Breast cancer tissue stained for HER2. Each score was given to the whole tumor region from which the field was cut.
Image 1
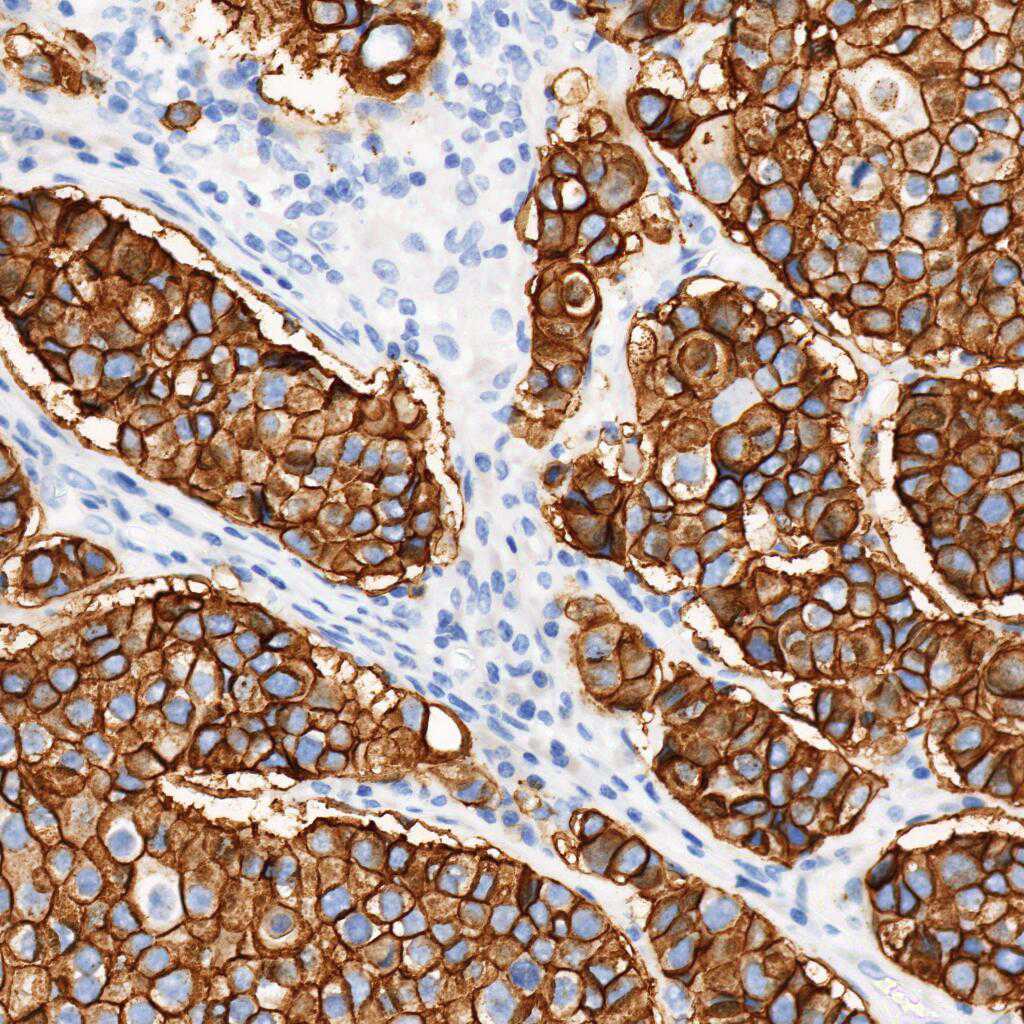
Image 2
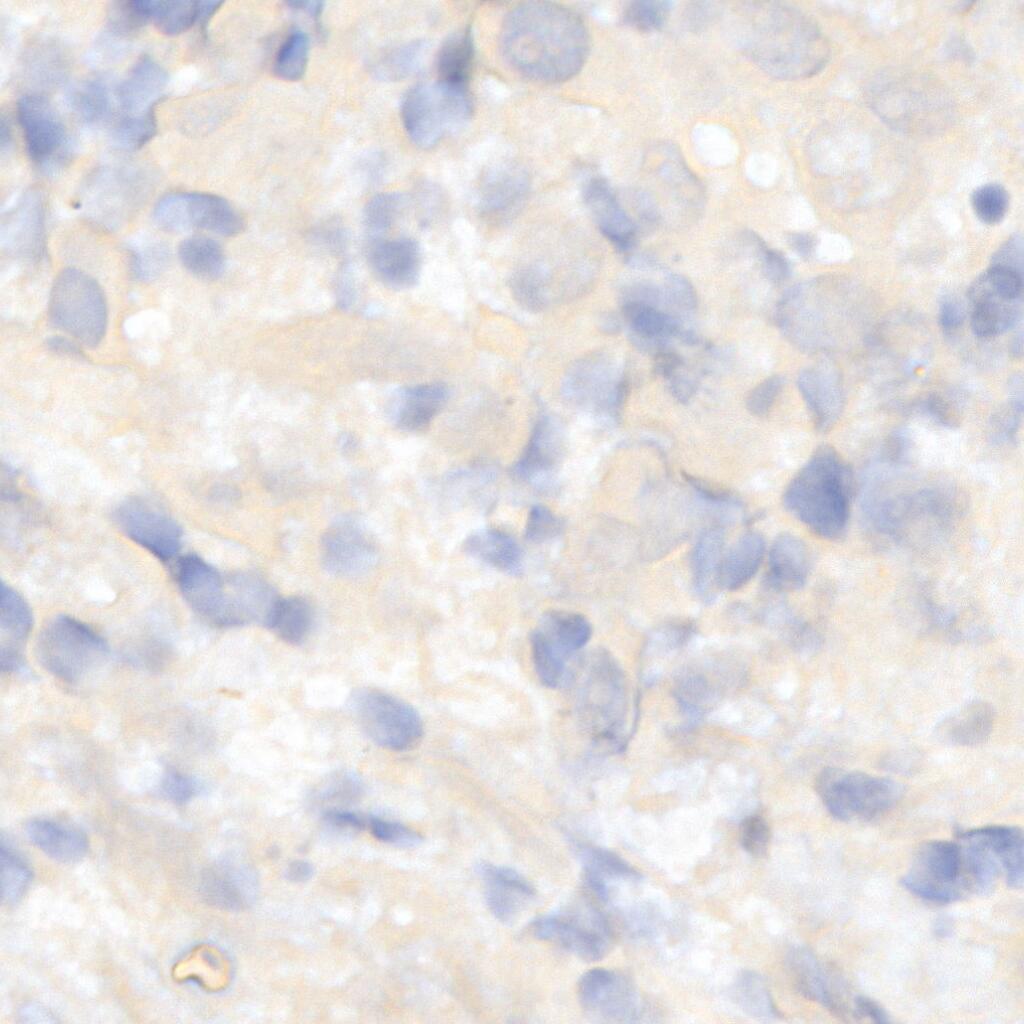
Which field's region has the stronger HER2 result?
The region of Image 1 (3+) scores higher than the region of Image 2 (0).
Image 1: positive.
Image 2: negative.